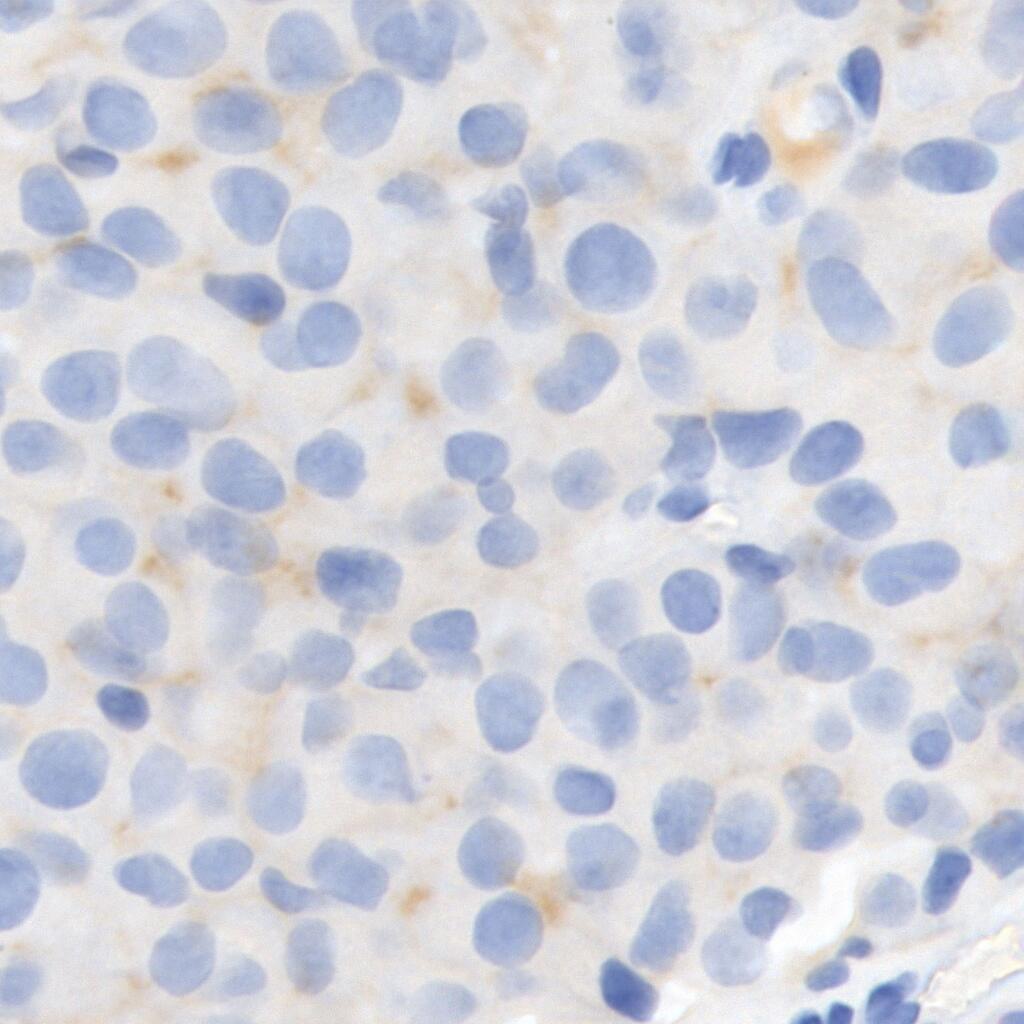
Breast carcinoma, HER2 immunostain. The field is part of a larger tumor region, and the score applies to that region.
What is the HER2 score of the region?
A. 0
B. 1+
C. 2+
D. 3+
A. 0